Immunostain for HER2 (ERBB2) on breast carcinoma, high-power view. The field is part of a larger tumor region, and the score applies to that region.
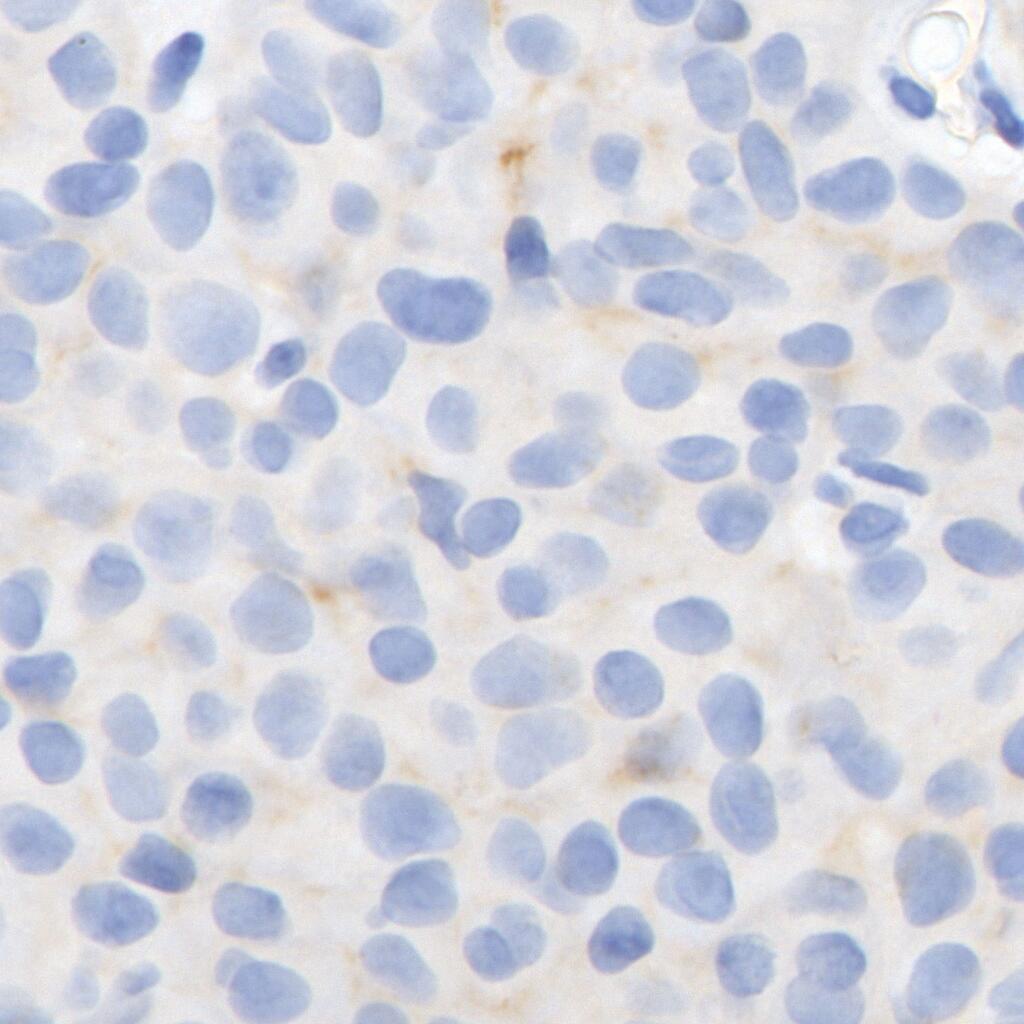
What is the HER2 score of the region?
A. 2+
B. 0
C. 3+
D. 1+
B. 0